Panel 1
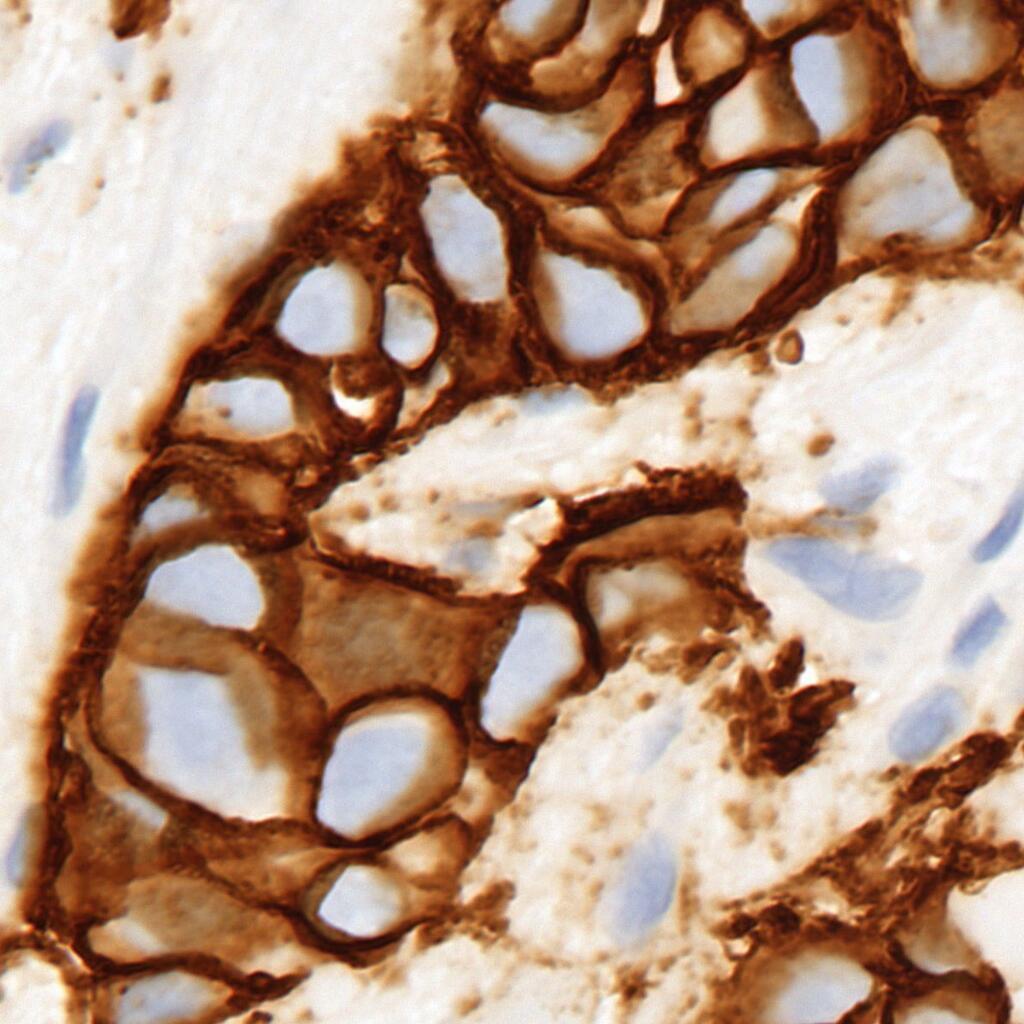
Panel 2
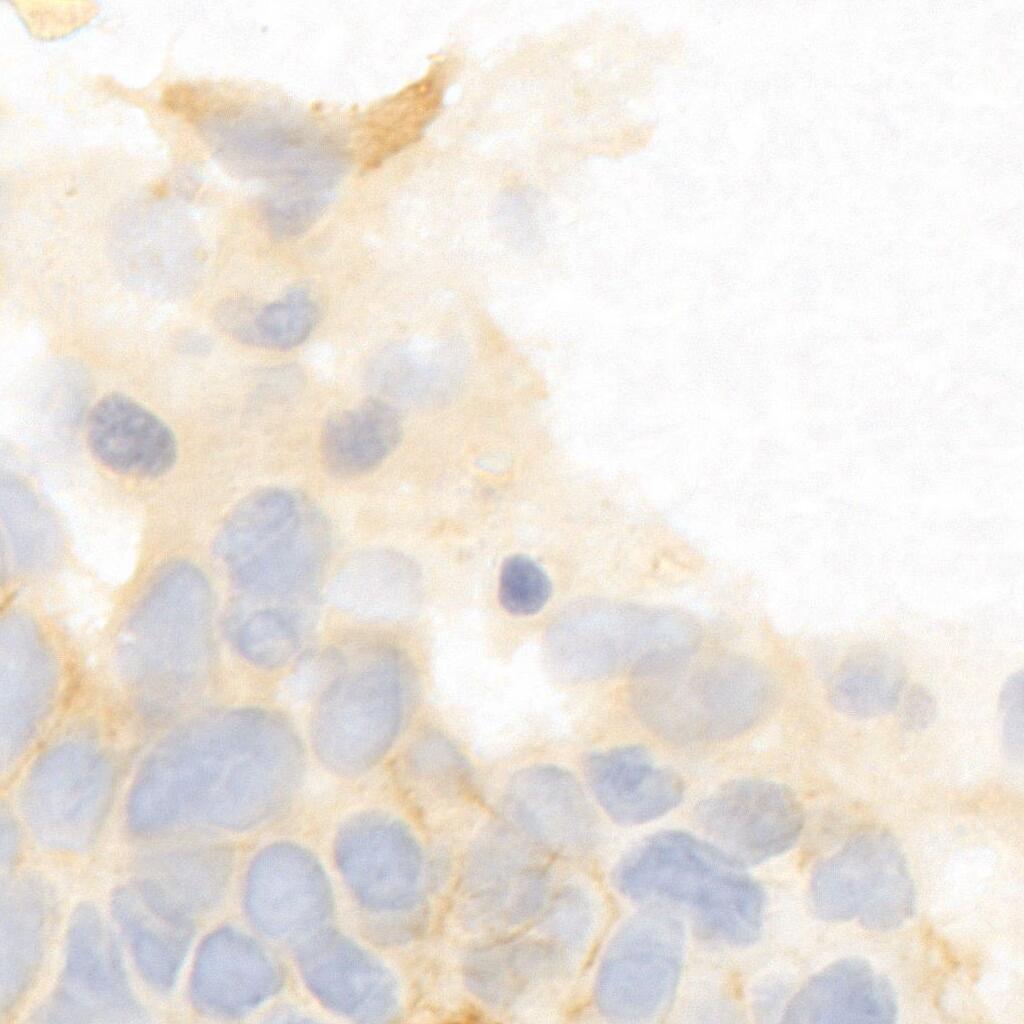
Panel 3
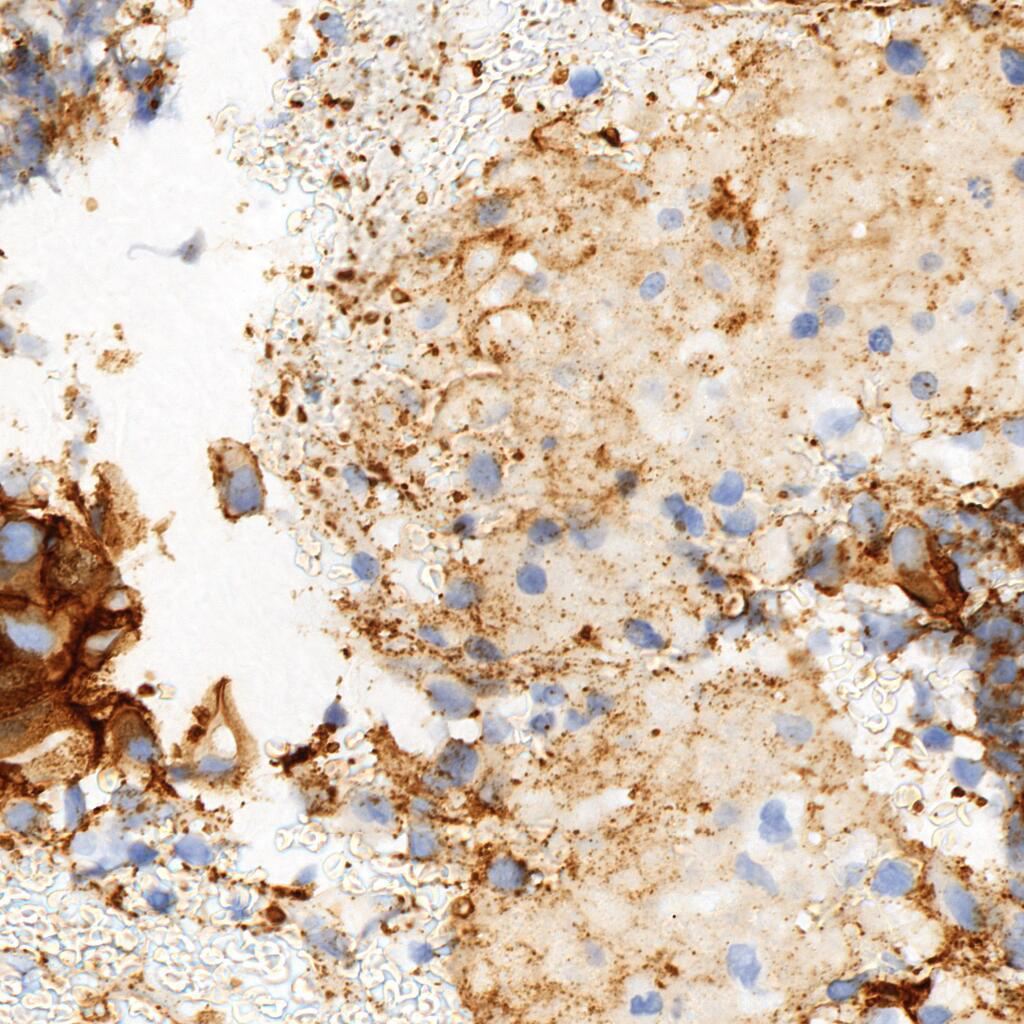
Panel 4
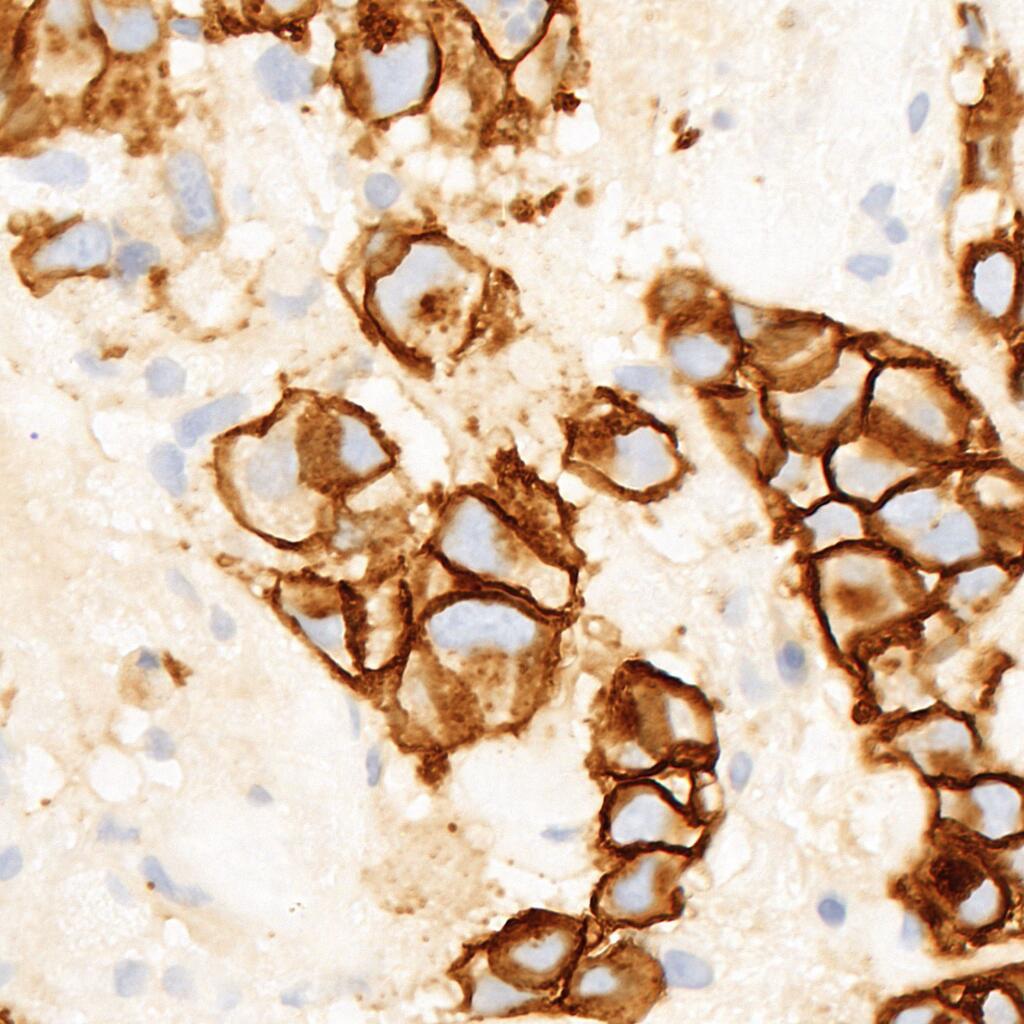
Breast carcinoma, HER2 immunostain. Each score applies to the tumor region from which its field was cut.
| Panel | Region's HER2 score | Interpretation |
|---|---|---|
| 1 | 3+ | positive |
| 2 | 1+ | negative |
| 3 | 3+ | positive |
| 4 | 3+ | positive |